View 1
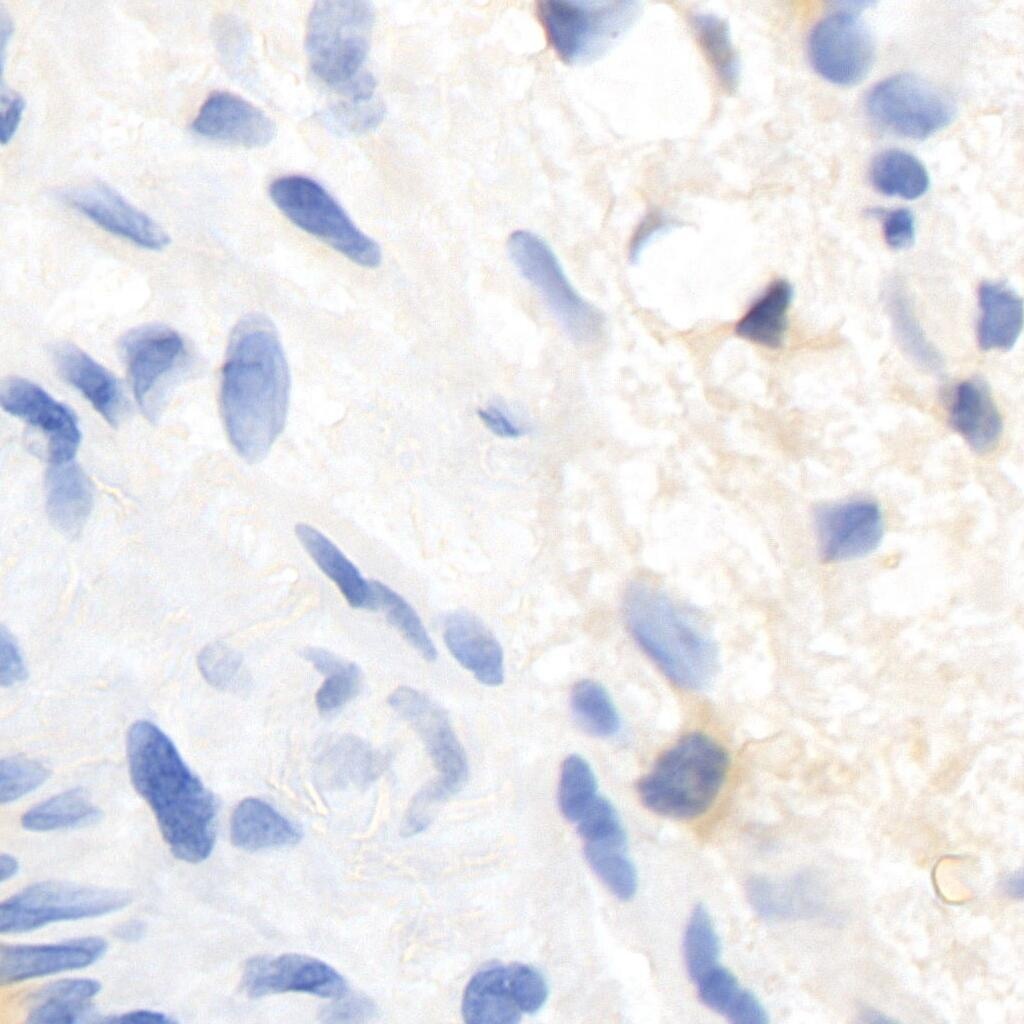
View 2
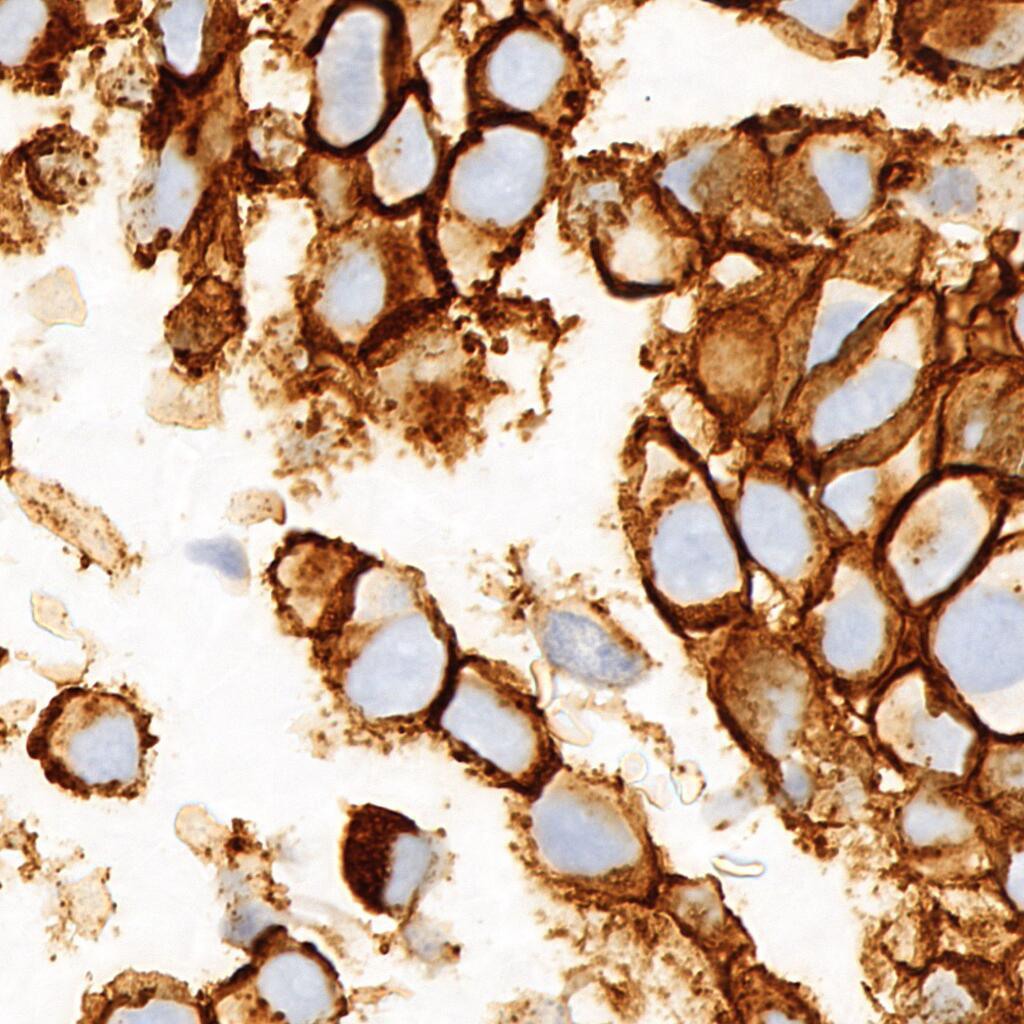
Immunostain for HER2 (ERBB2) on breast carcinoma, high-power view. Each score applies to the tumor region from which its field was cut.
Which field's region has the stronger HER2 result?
The region of View 2 (3+) scores higher than the region of View 1 (0).
View 1: negative.
View 2: positive.